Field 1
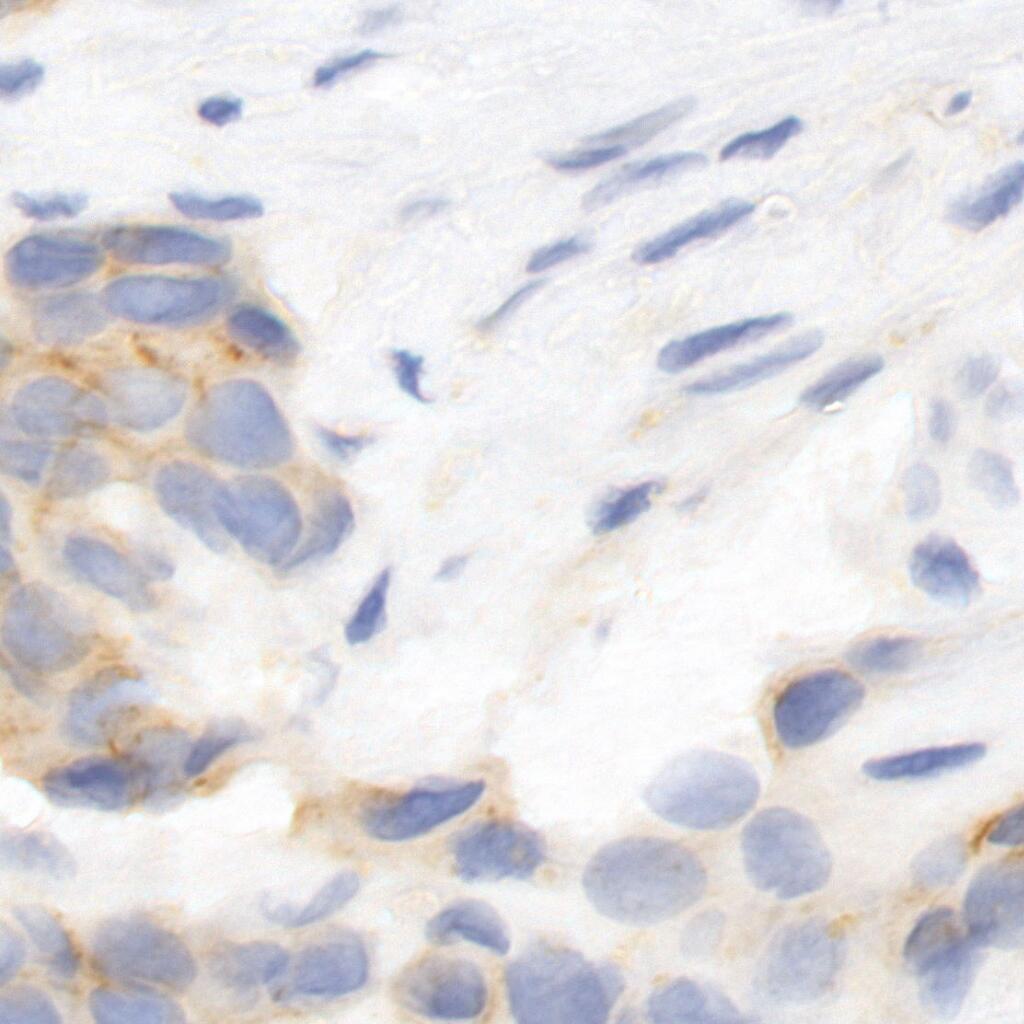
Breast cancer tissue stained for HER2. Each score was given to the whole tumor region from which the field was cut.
HER2 score of the region: 1+ (negative).
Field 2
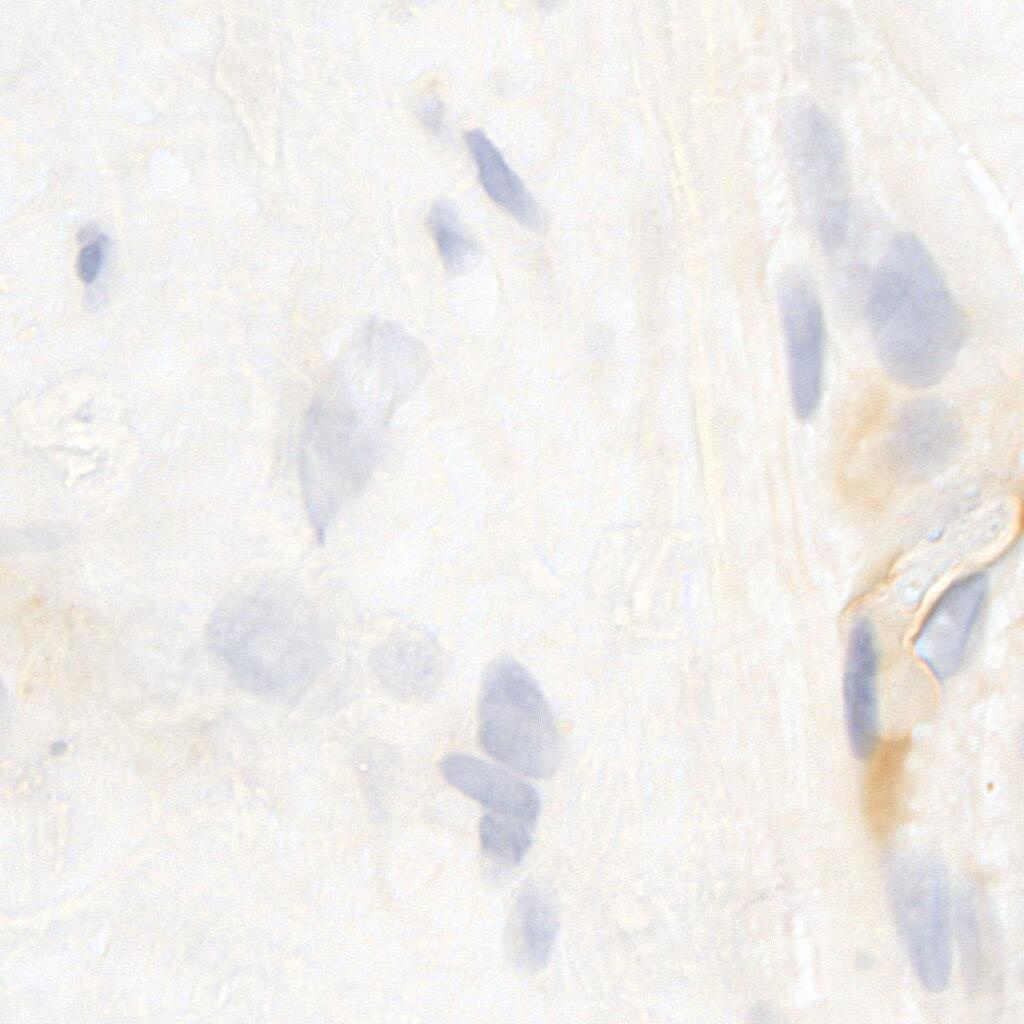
The region scores 0, which is negative.
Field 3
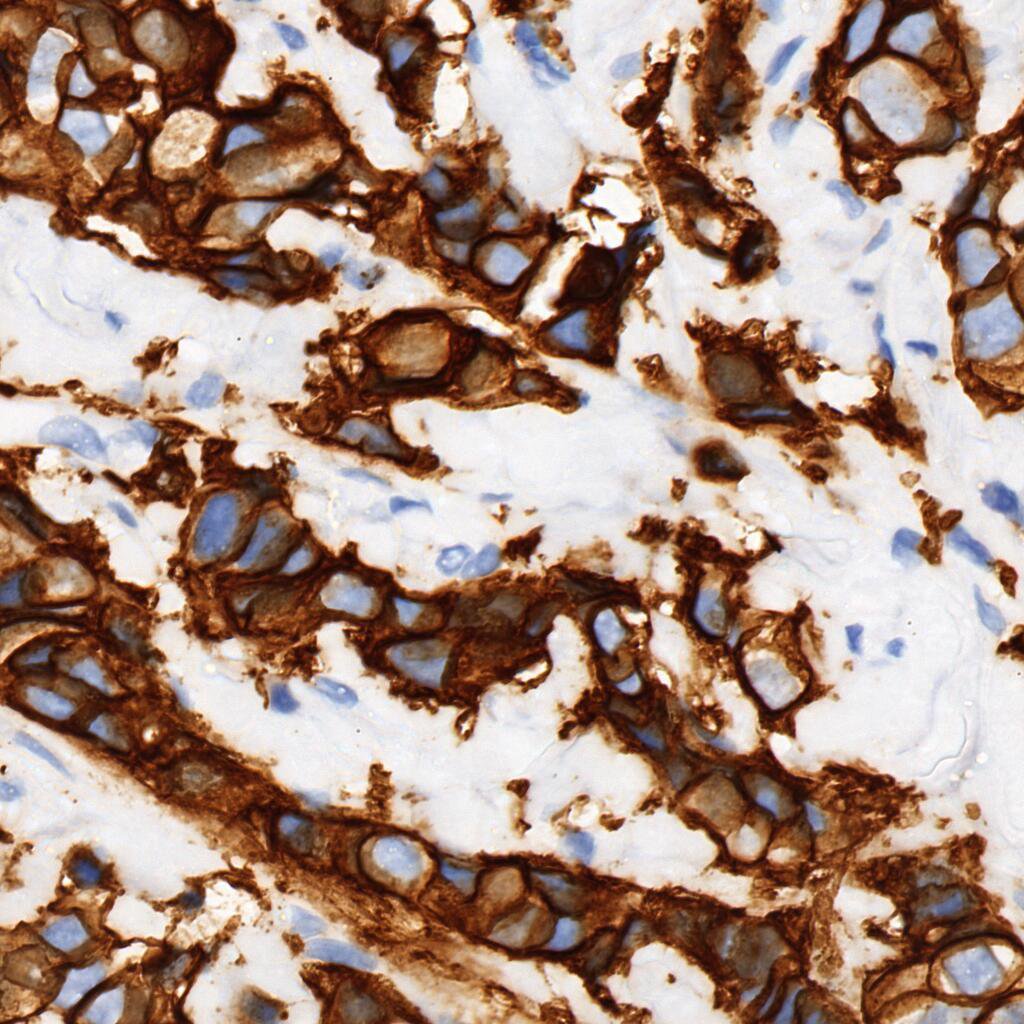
The region scores 3+, a score defined as intense, complete circumferential membrane staining in over 10% of tumor cells. The result is positive.